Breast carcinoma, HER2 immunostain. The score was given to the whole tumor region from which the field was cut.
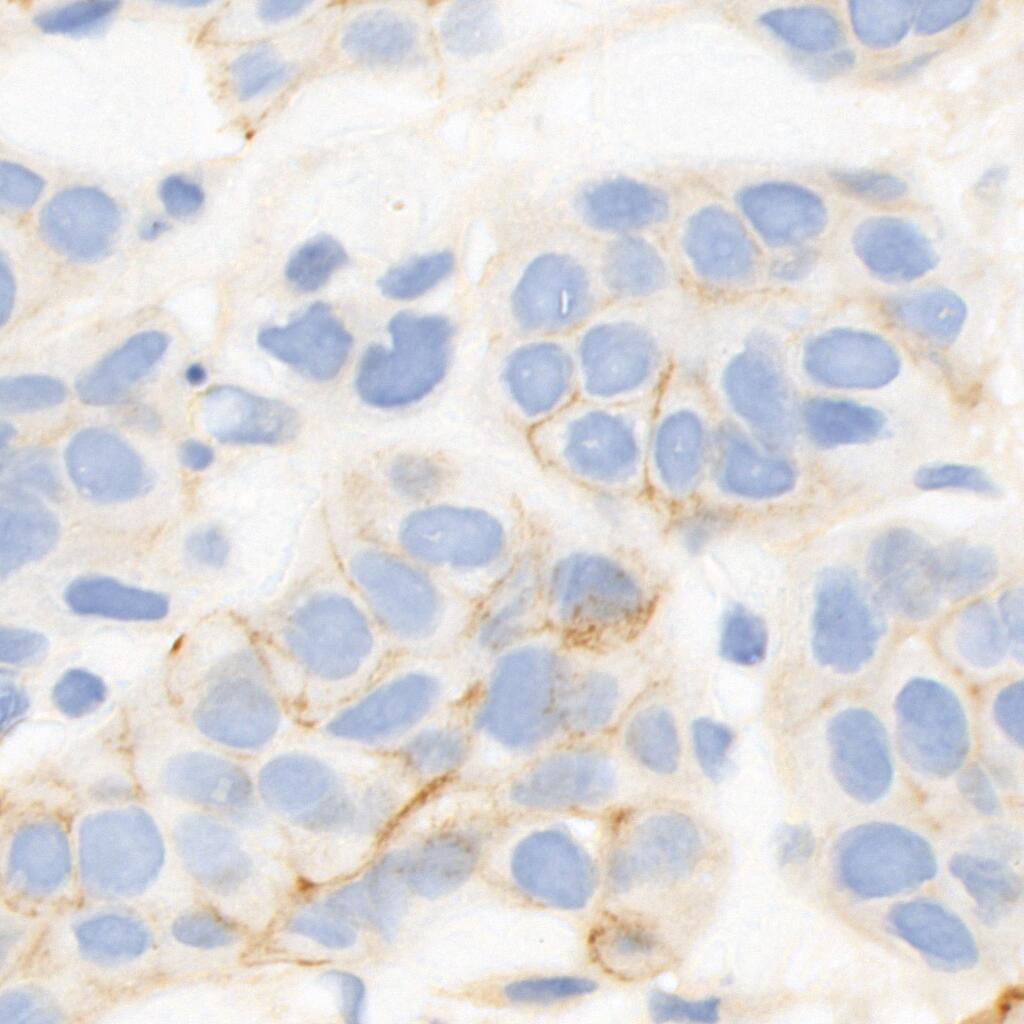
HER2 score of the region: 1+
Interpretation: negative